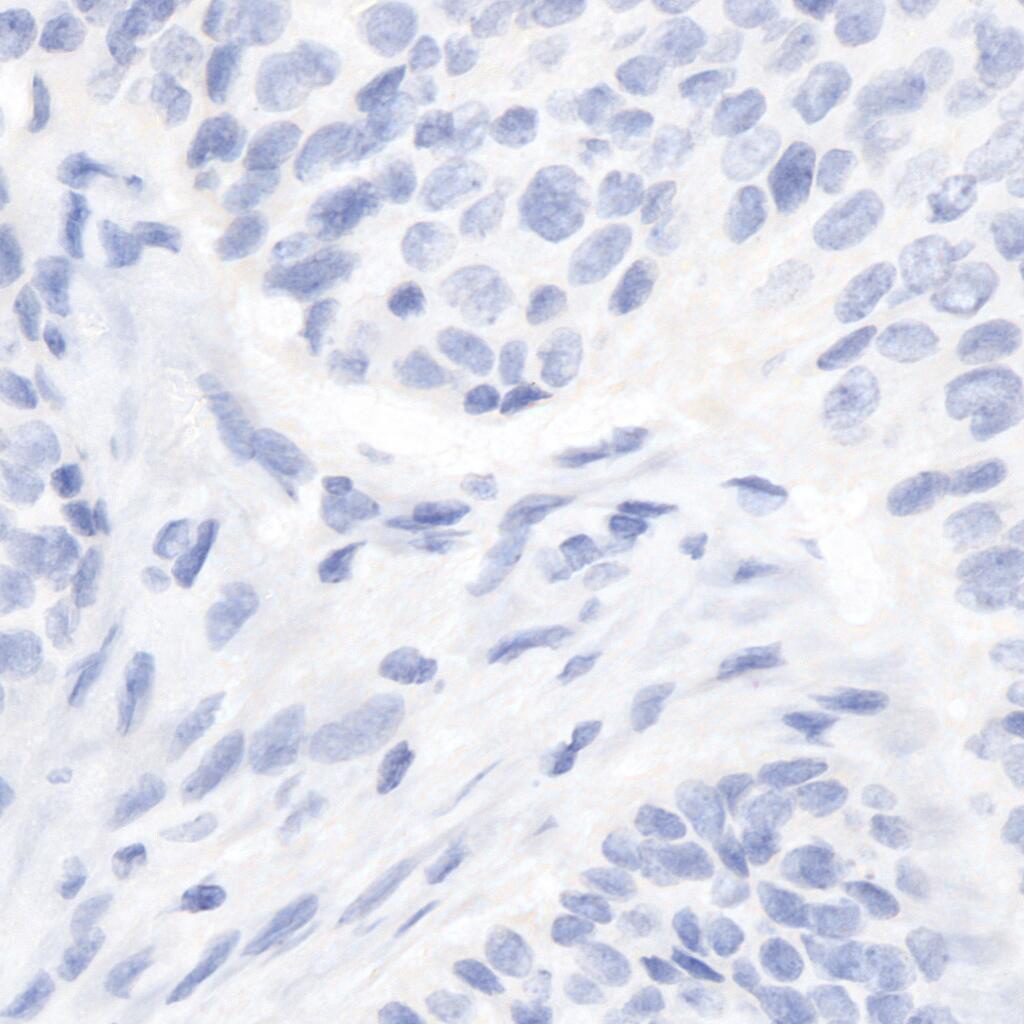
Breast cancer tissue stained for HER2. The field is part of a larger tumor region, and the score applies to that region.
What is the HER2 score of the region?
The region is negative for HER2 by immunohistochemistry (score 0).